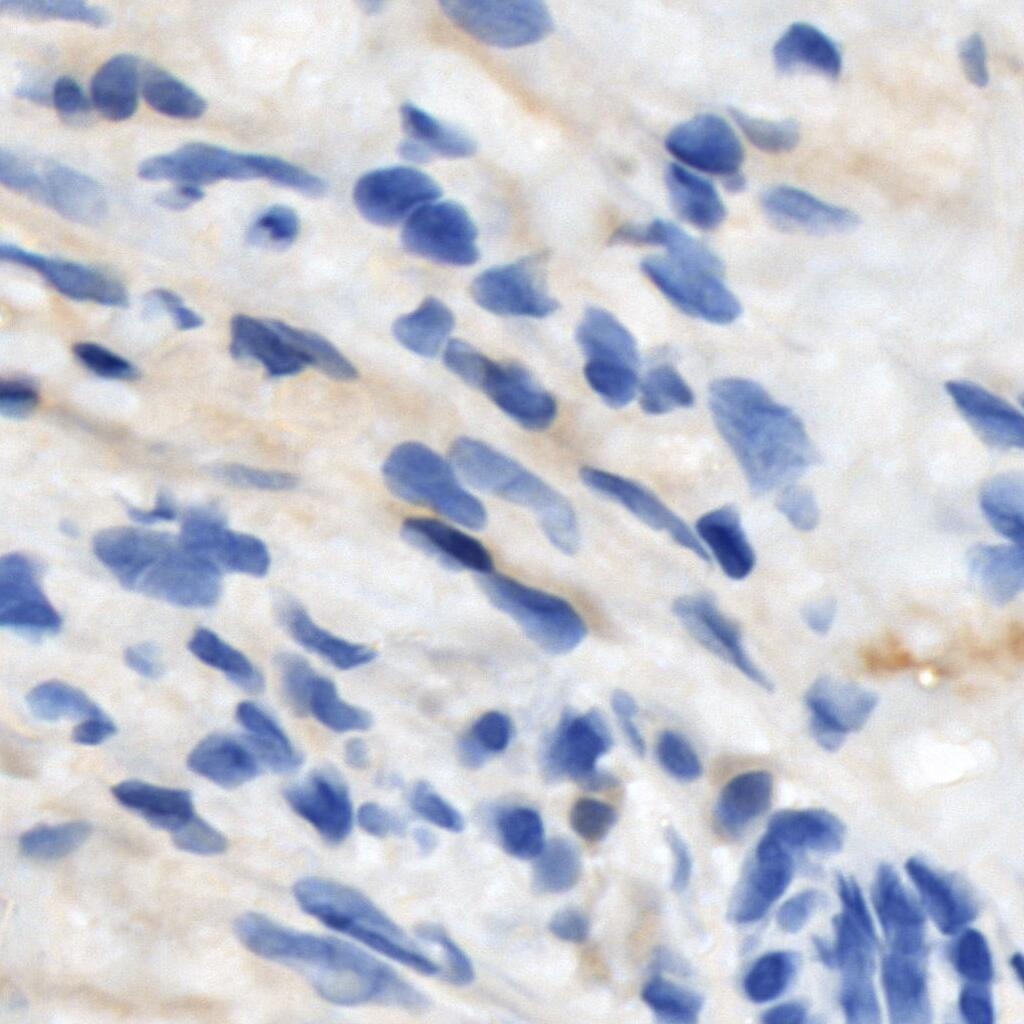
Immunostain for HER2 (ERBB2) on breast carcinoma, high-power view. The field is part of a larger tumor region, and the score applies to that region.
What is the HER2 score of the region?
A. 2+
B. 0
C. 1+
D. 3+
B. 0